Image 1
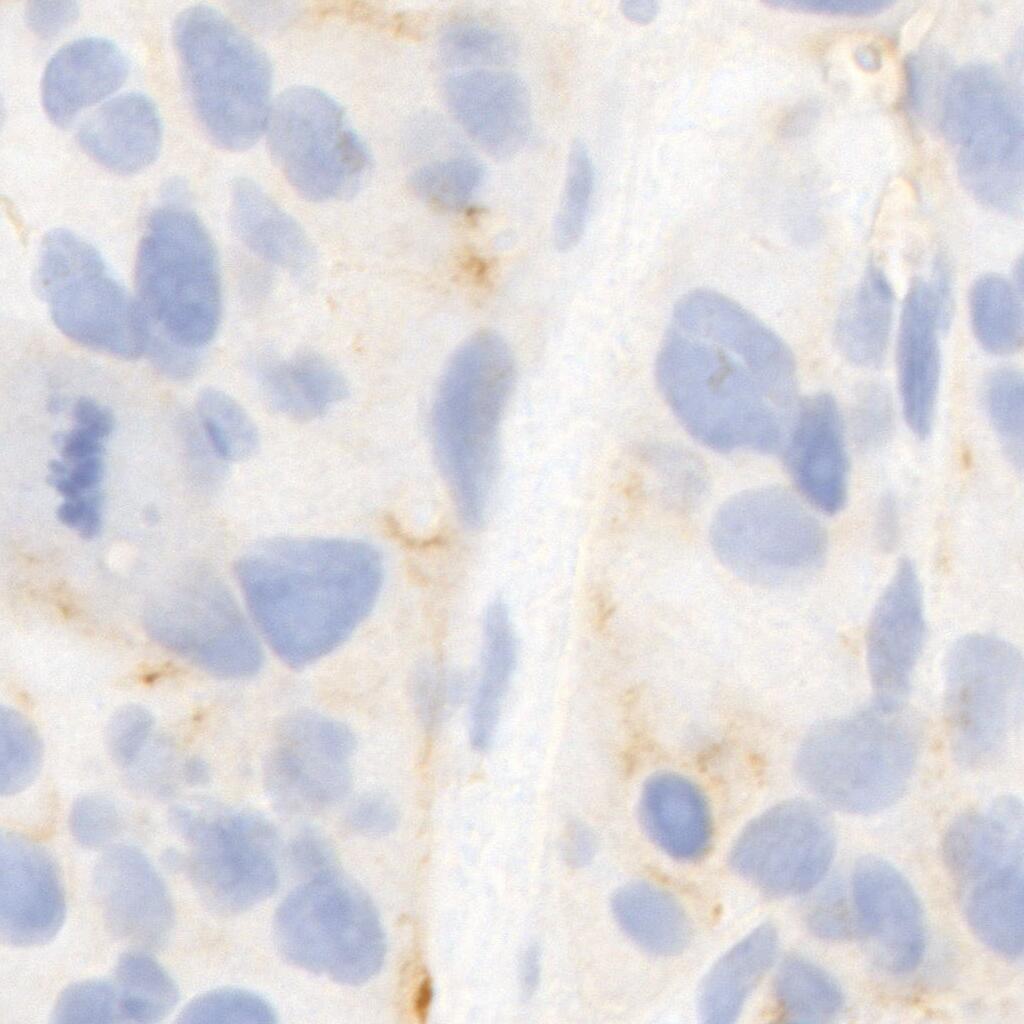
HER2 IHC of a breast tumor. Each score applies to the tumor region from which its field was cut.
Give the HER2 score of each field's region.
The region is negative for HER2 by immunohistochemistry (score 1+).
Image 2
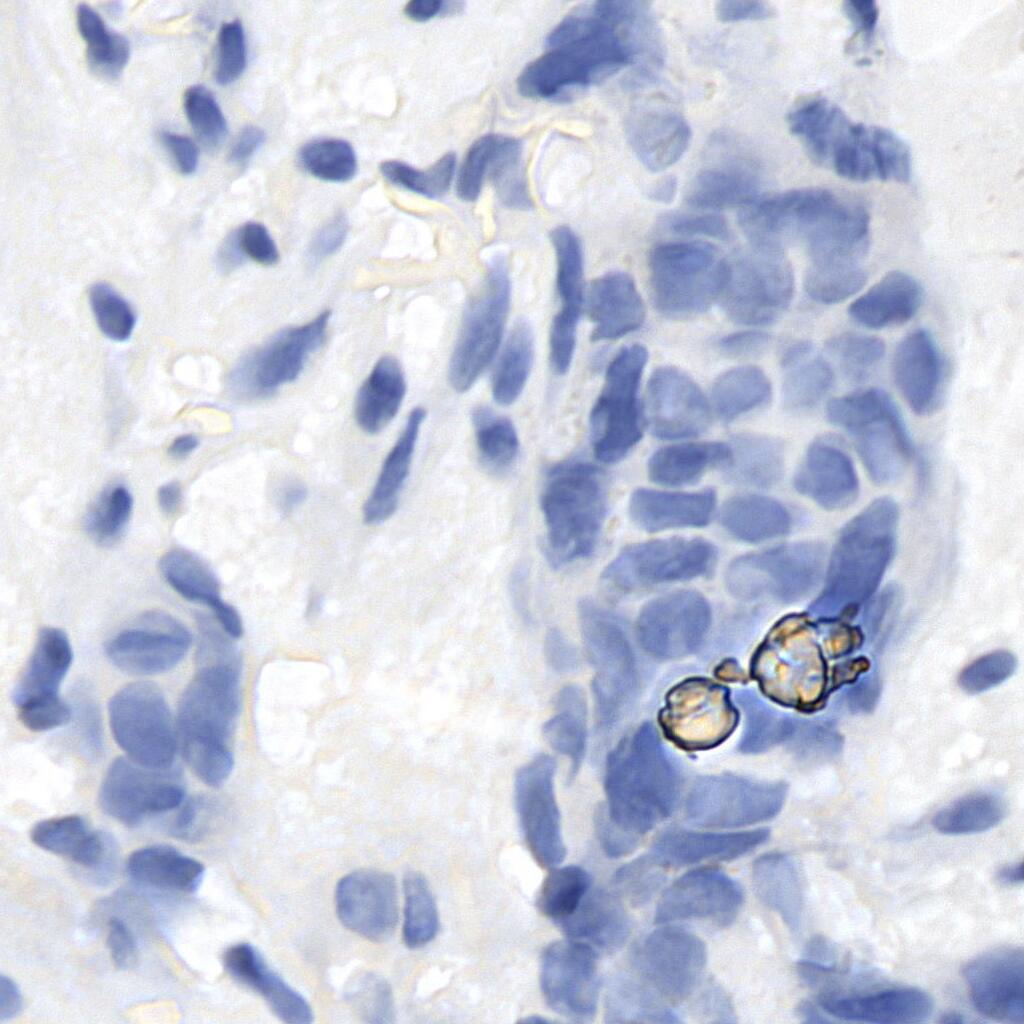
HER2 score of the region: 0 (negative).